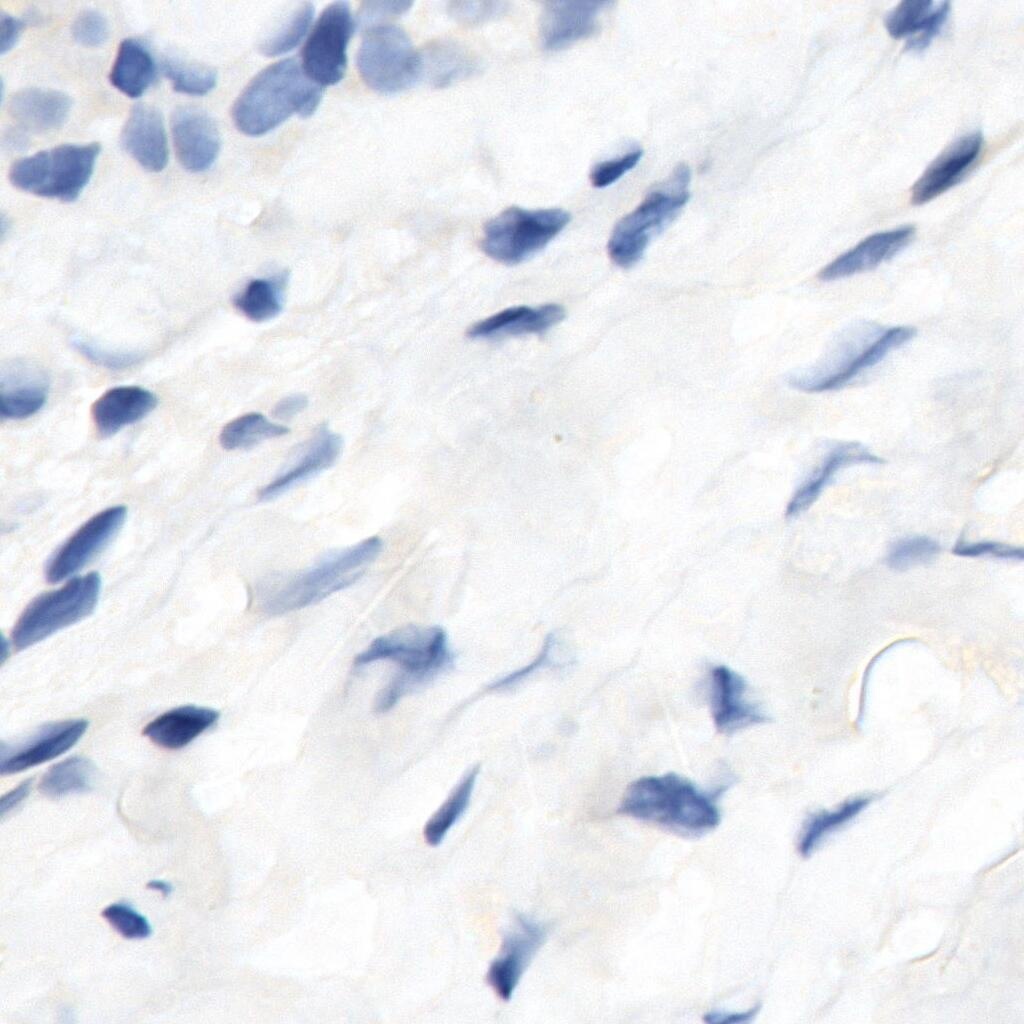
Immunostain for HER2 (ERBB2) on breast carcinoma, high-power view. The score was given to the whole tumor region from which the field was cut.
HER2 score of the region: 0
Interpretation: negative